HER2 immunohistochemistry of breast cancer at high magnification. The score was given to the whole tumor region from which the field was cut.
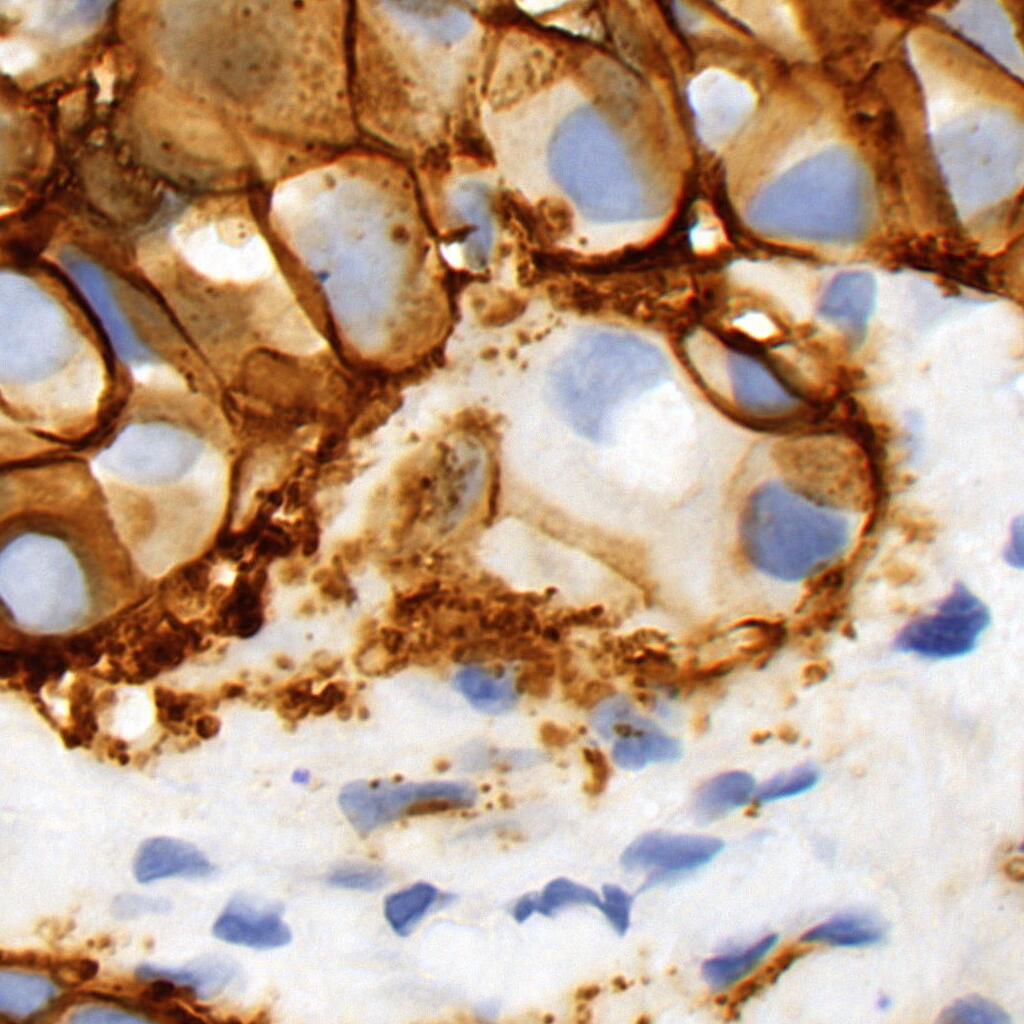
Region's HER2 IHC score: 3+, positive.